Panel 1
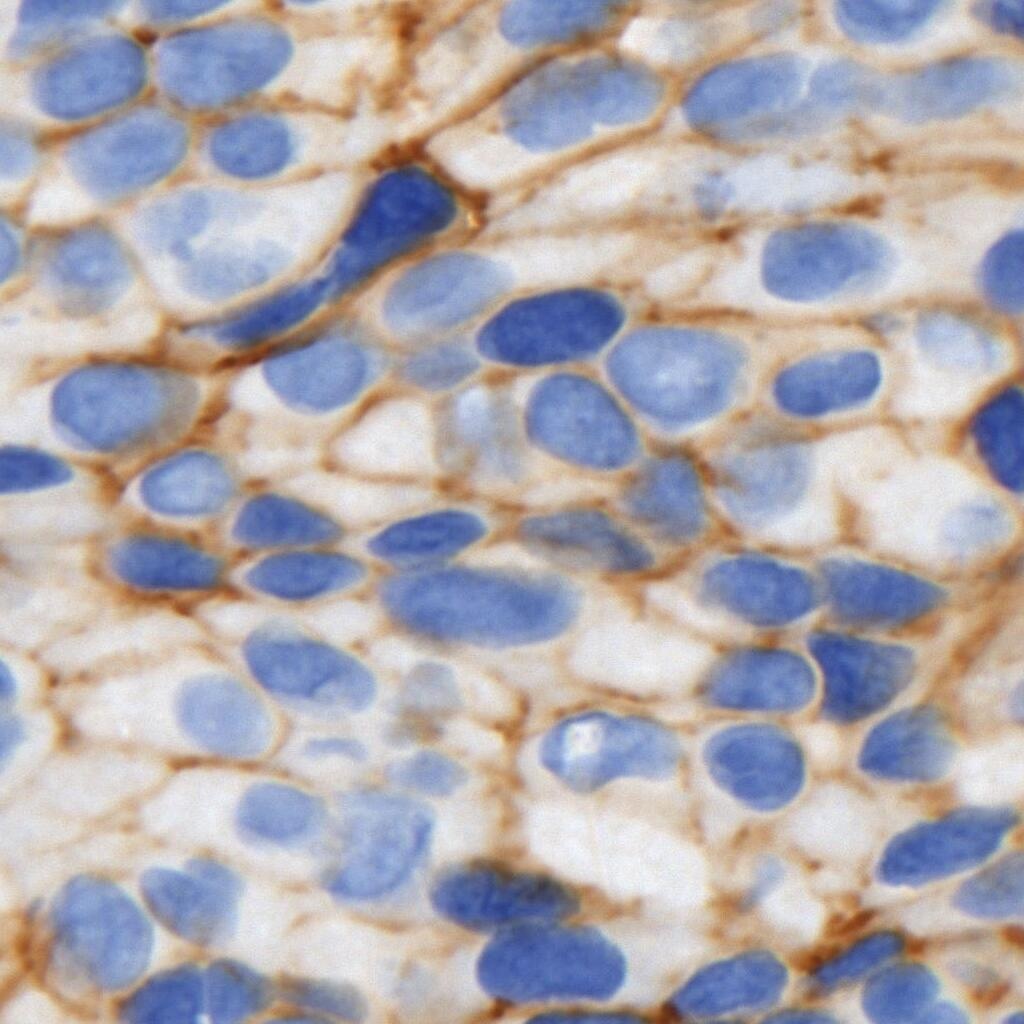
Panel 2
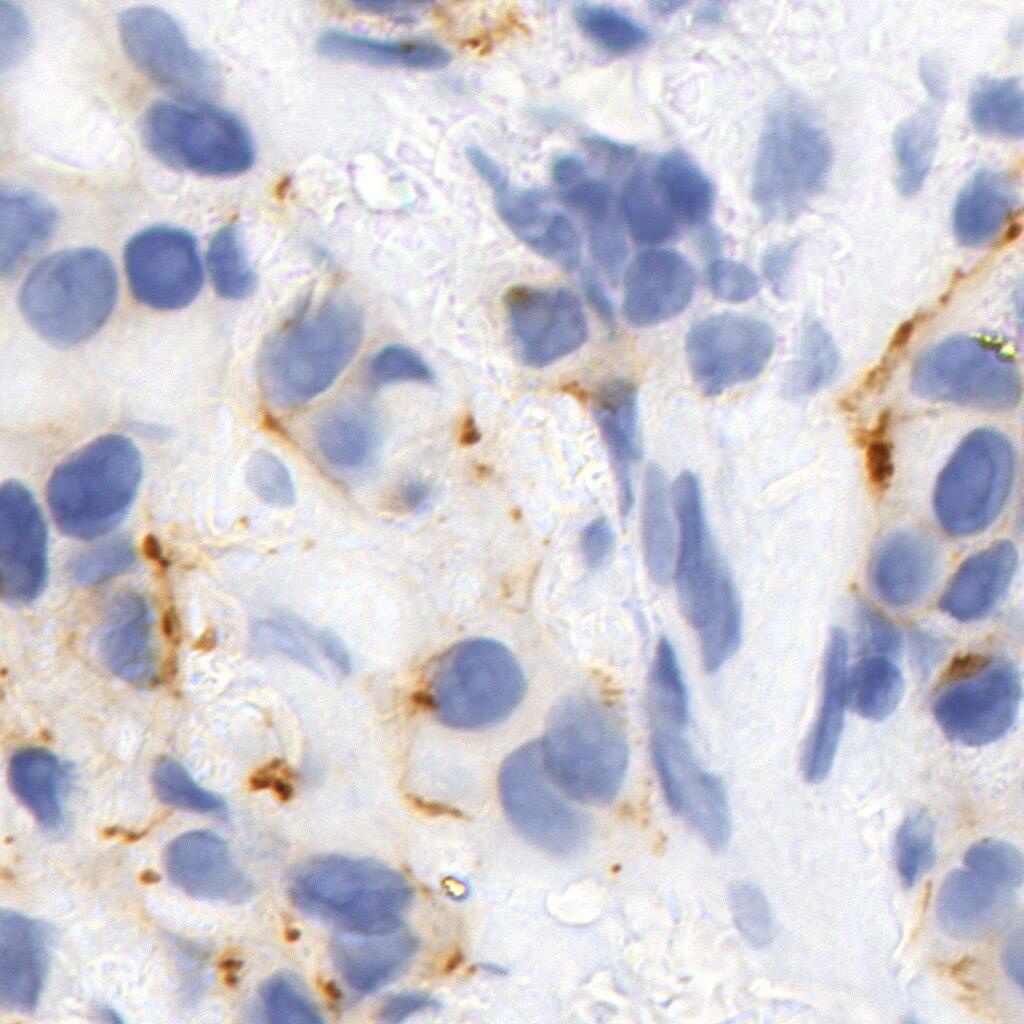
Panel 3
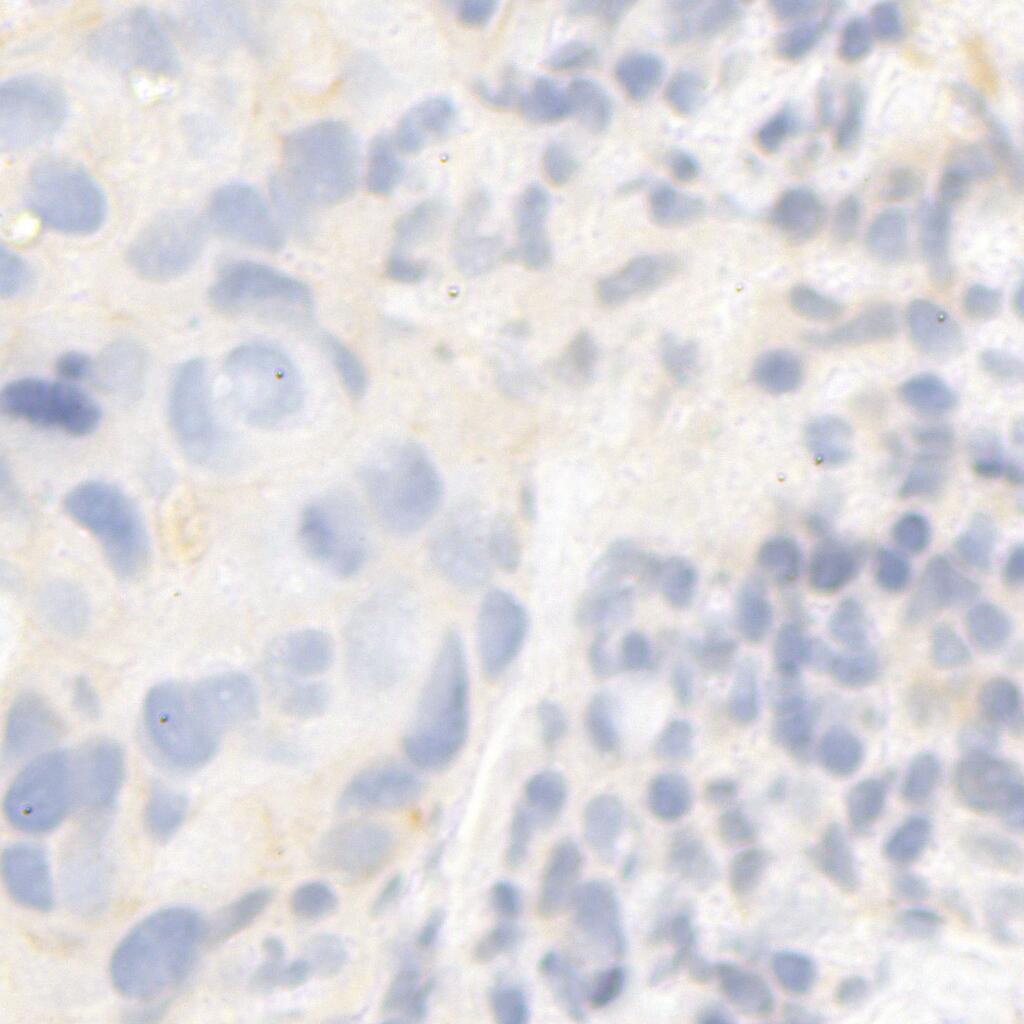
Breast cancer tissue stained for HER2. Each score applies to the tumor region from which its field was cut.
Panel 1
{"region_her2_ihc_score": "2+", "interpretation": "equivocal"}
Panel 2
{"region_her2_ihc_score": "1+", "interpretation": "negative"}
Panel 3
{"region_her2_ihc_score": "0", "interpretation": "negative"}